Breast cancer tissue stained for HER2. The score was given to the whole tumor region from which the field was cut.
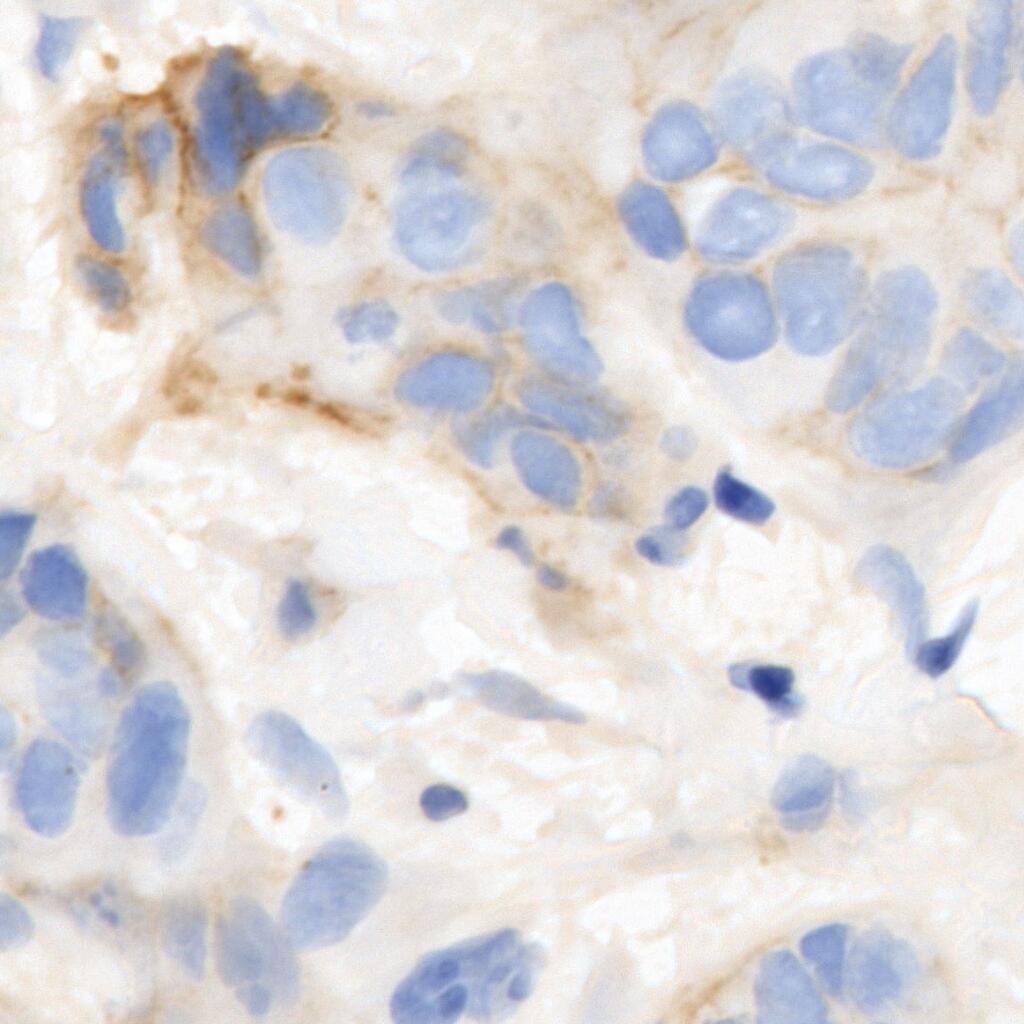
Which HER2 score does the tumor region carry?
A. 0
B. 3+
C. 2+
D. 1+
D. 1+